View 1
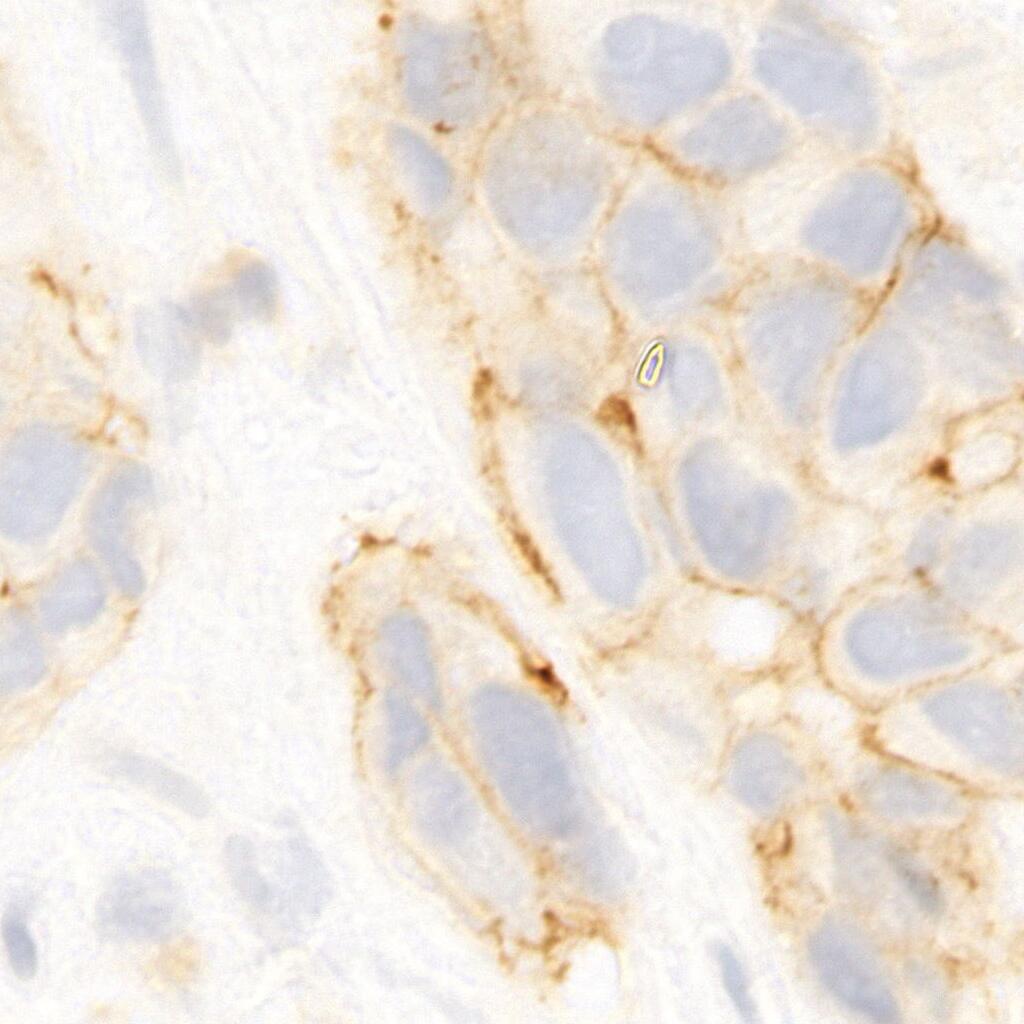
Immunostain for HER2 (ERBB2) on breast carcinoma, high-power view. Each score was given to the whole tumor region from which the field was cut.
{"region_her2_score": "1+", "interpretation": "negative"}
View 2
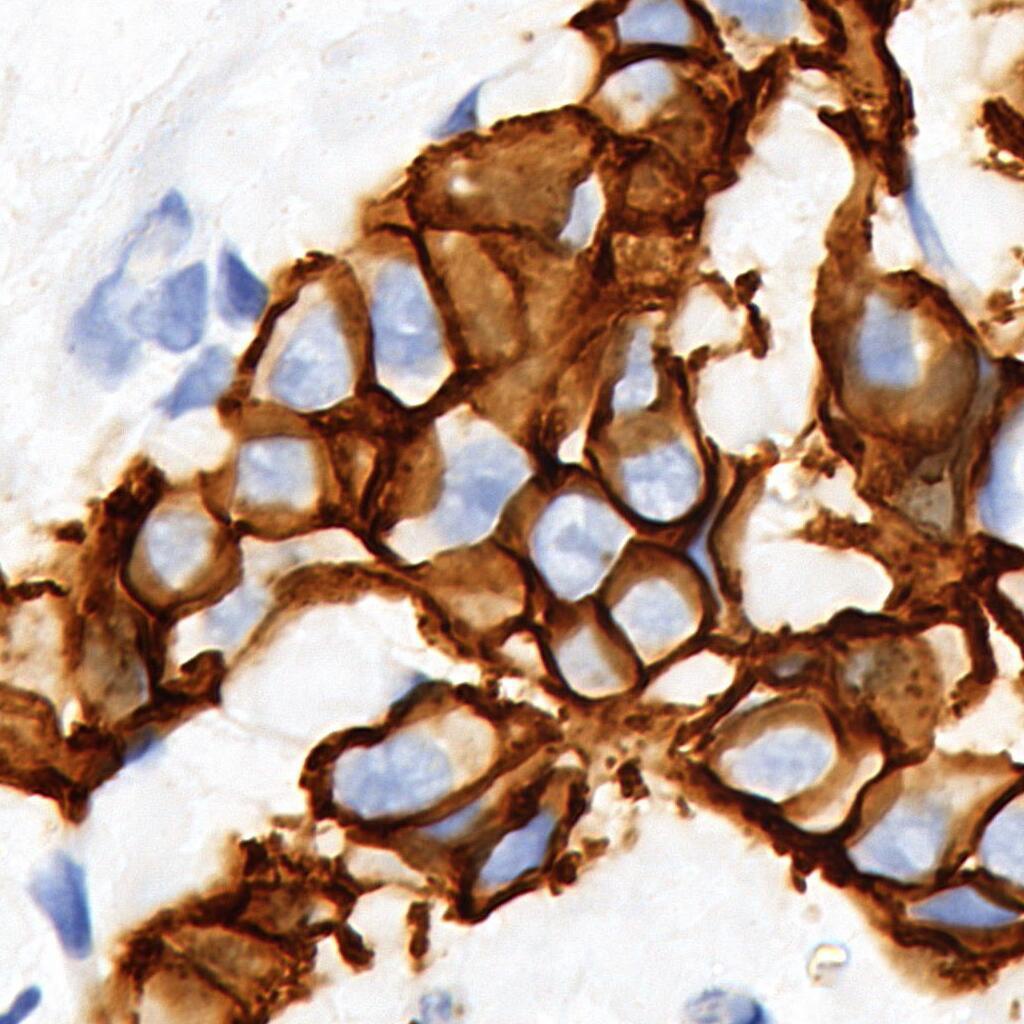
{"region_her2_score": "3+", "interpretation": "positive"}